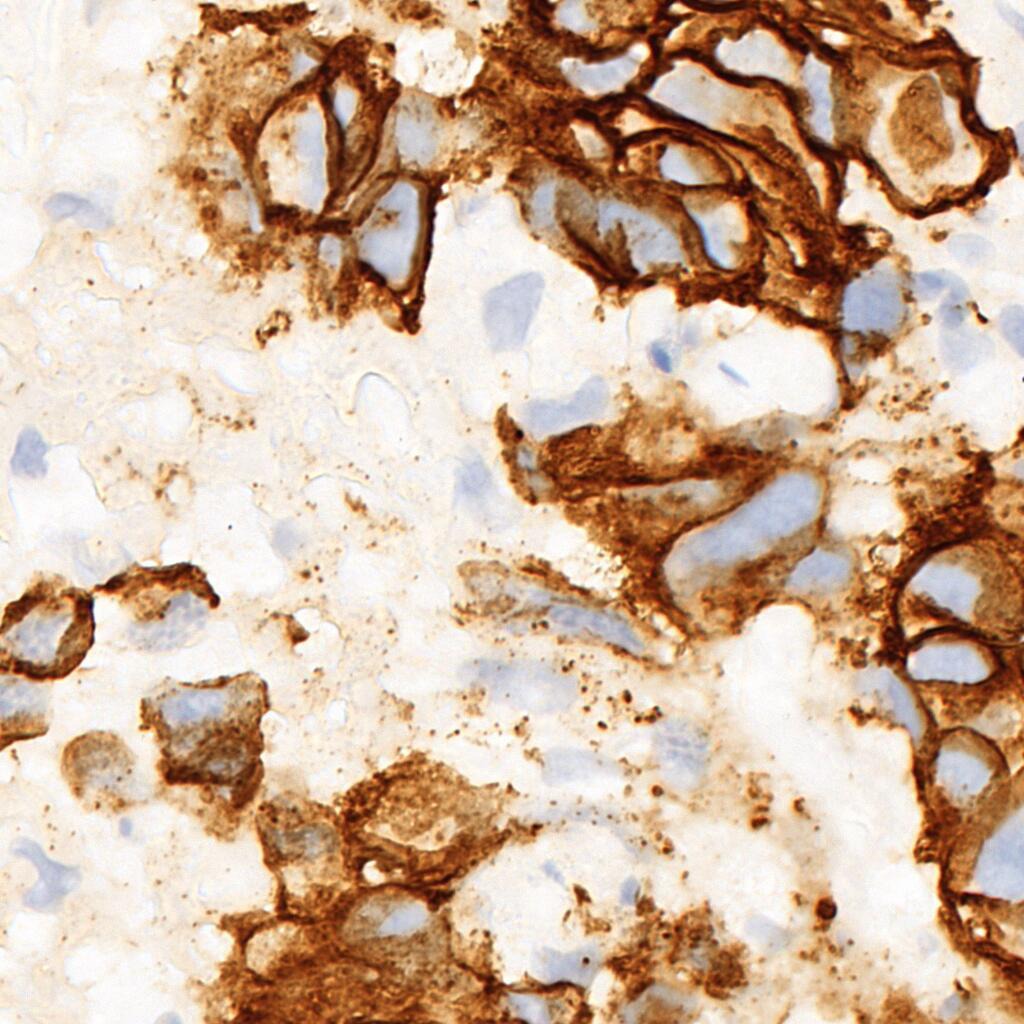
HER2 IHC of a breast tumor.
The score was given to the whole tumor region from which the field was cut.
IHC score of the tumor region: 3+ (positive).